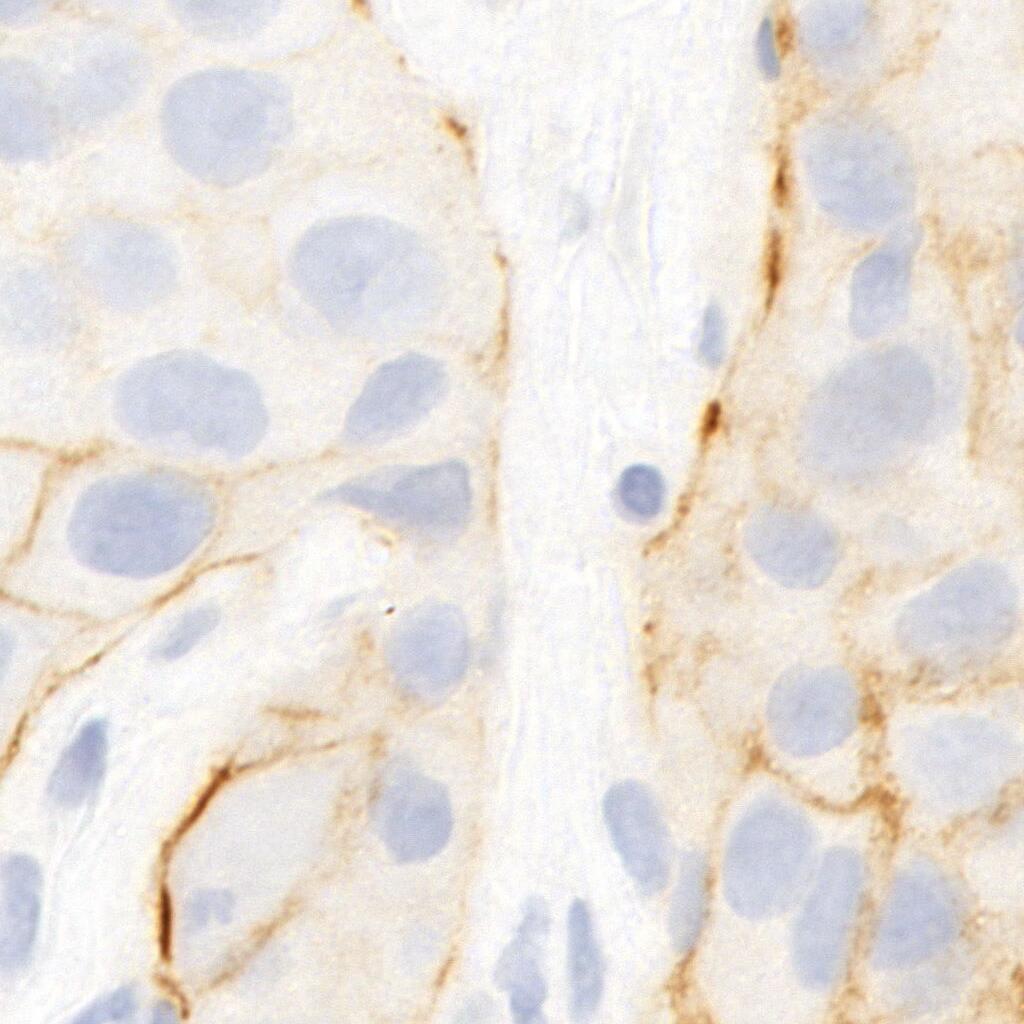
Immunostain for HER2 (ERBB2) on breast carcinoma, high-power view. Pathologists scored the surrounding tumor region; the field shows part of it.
The region scores 1+, which is negative.